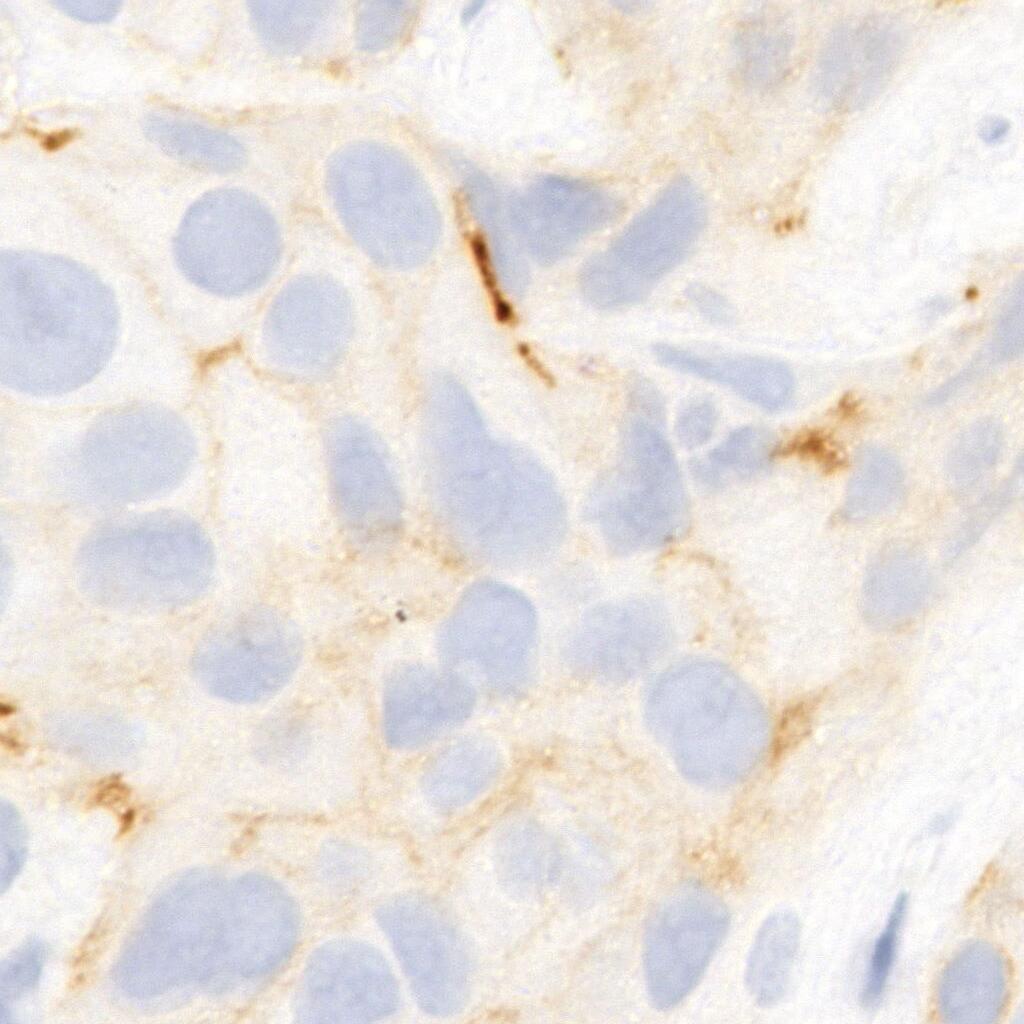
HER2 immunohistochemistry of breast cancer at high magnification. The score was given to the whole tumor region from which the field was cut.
{"region_her2_ihc_score": "1+", "interpretation": "negative"}